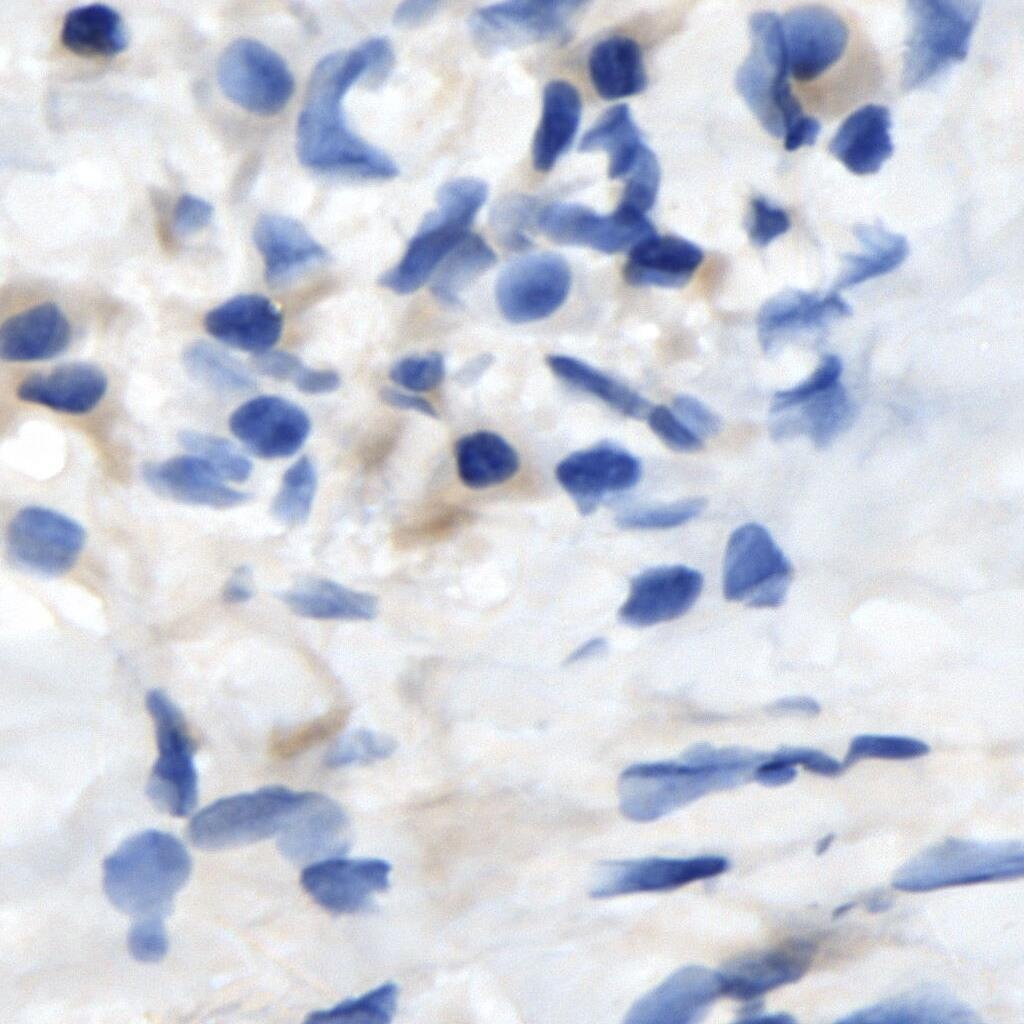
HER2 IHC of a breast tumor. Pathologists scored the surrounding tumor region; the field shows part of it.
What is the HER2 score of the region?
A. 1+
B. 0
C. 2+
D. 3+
B. 0